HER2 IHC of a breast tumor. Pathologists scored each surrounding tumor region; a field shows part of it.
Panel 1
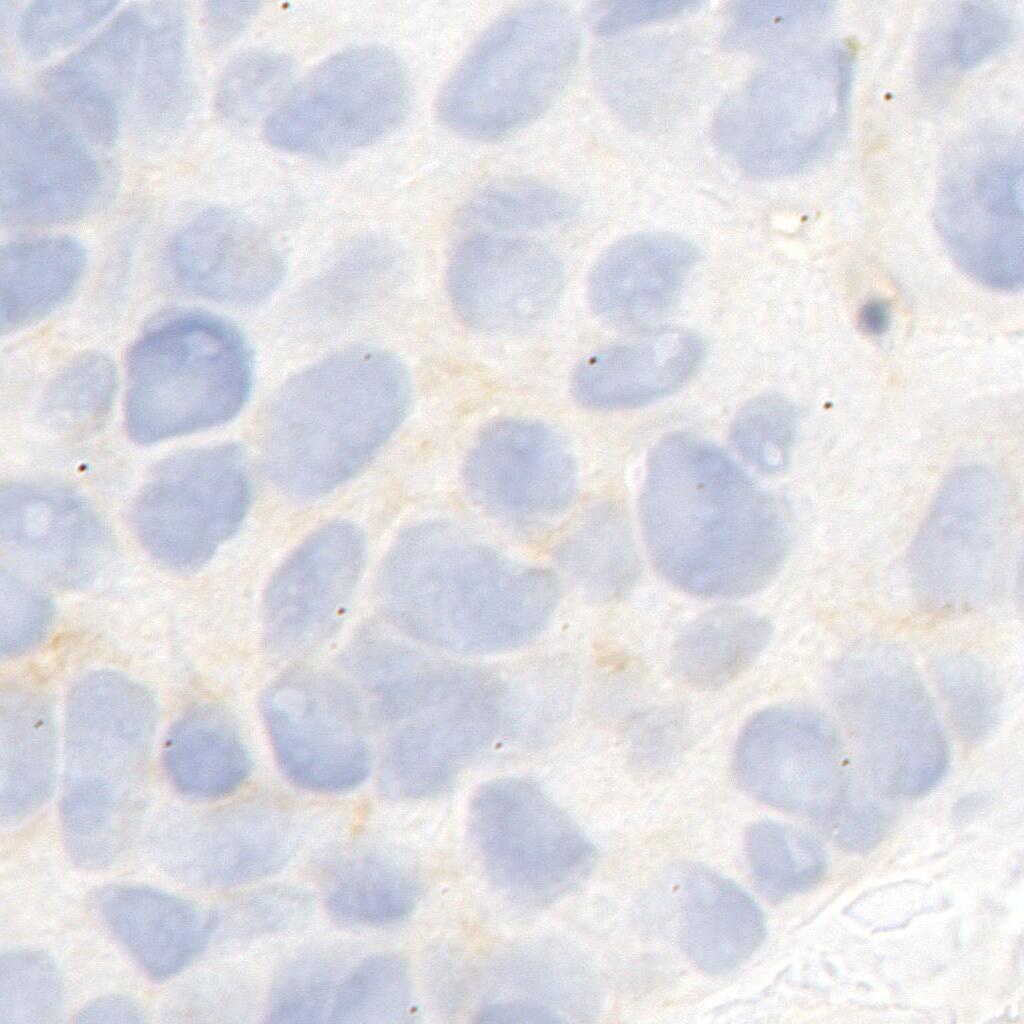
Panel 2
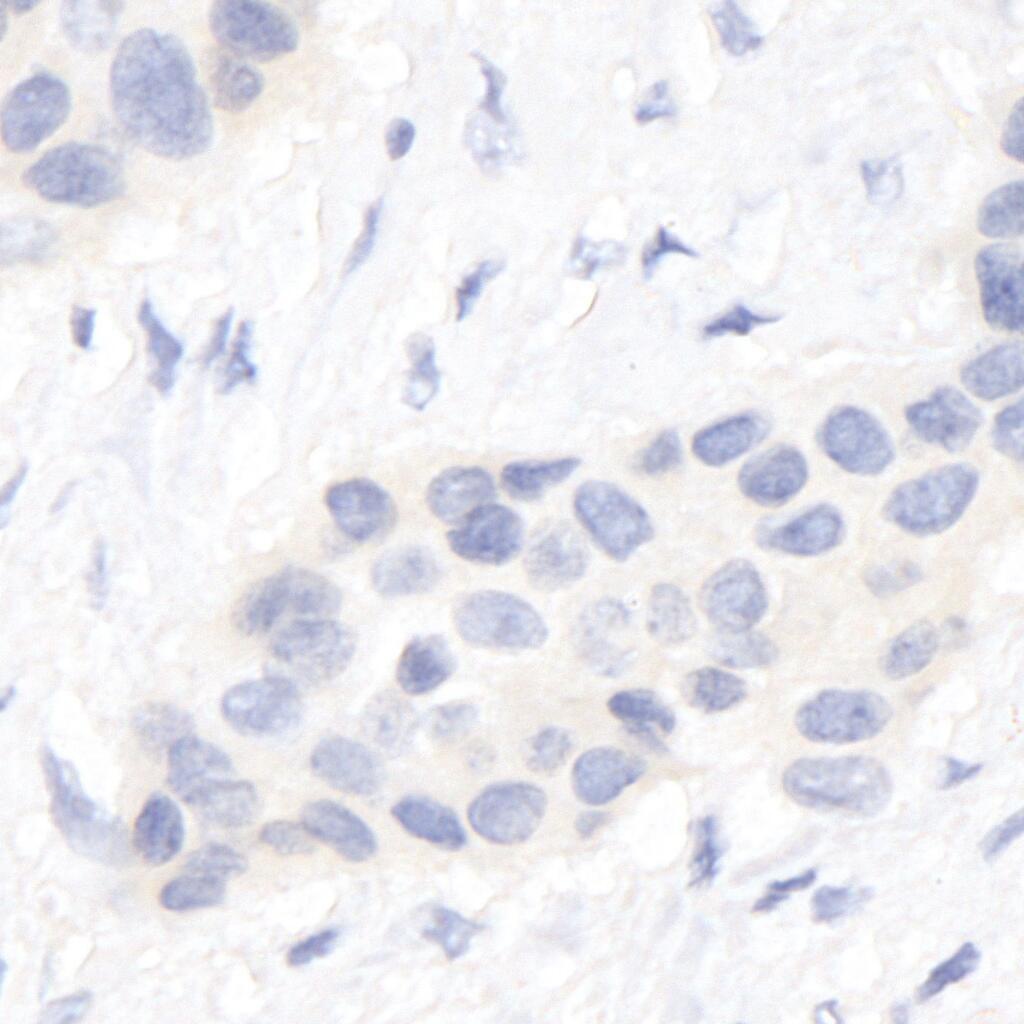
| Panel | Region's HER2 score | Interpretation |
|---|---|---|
| 1 | 0 | negative |
| 2 | 0 | negative |